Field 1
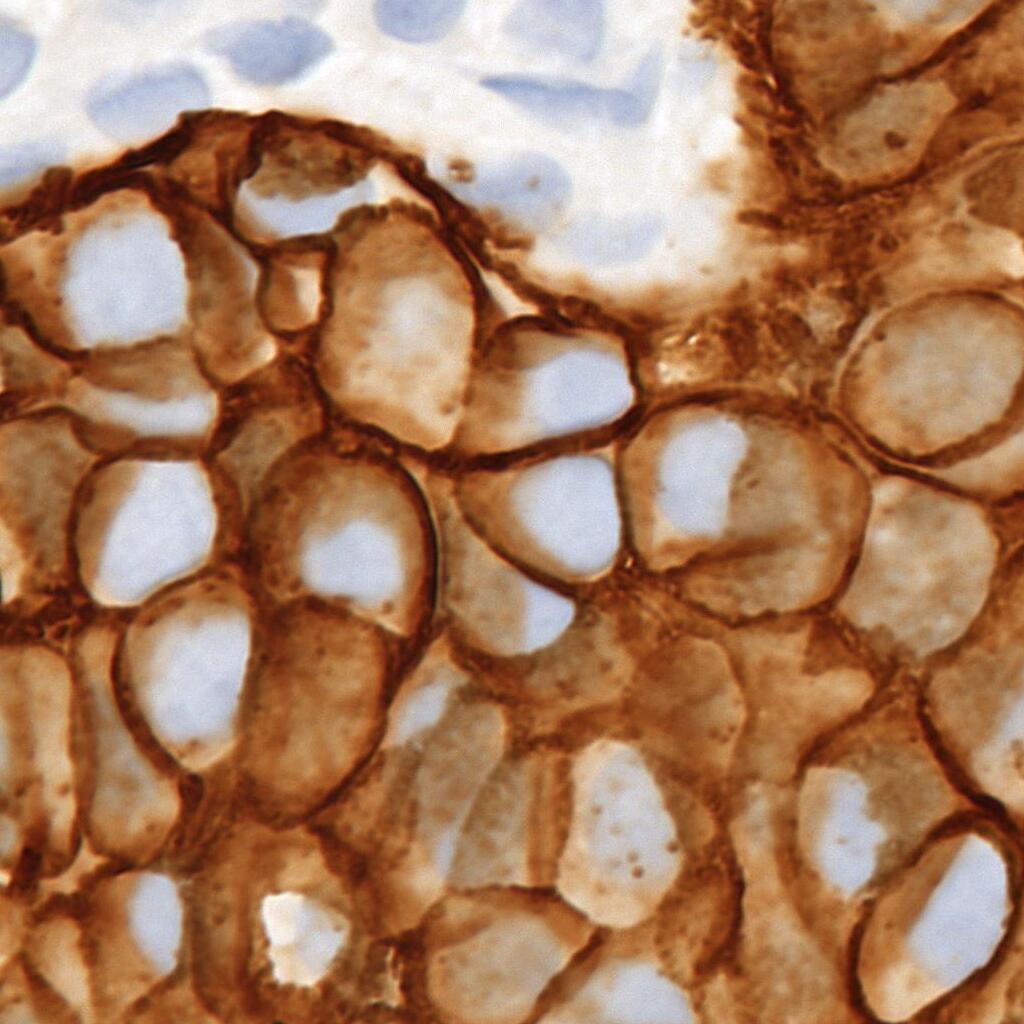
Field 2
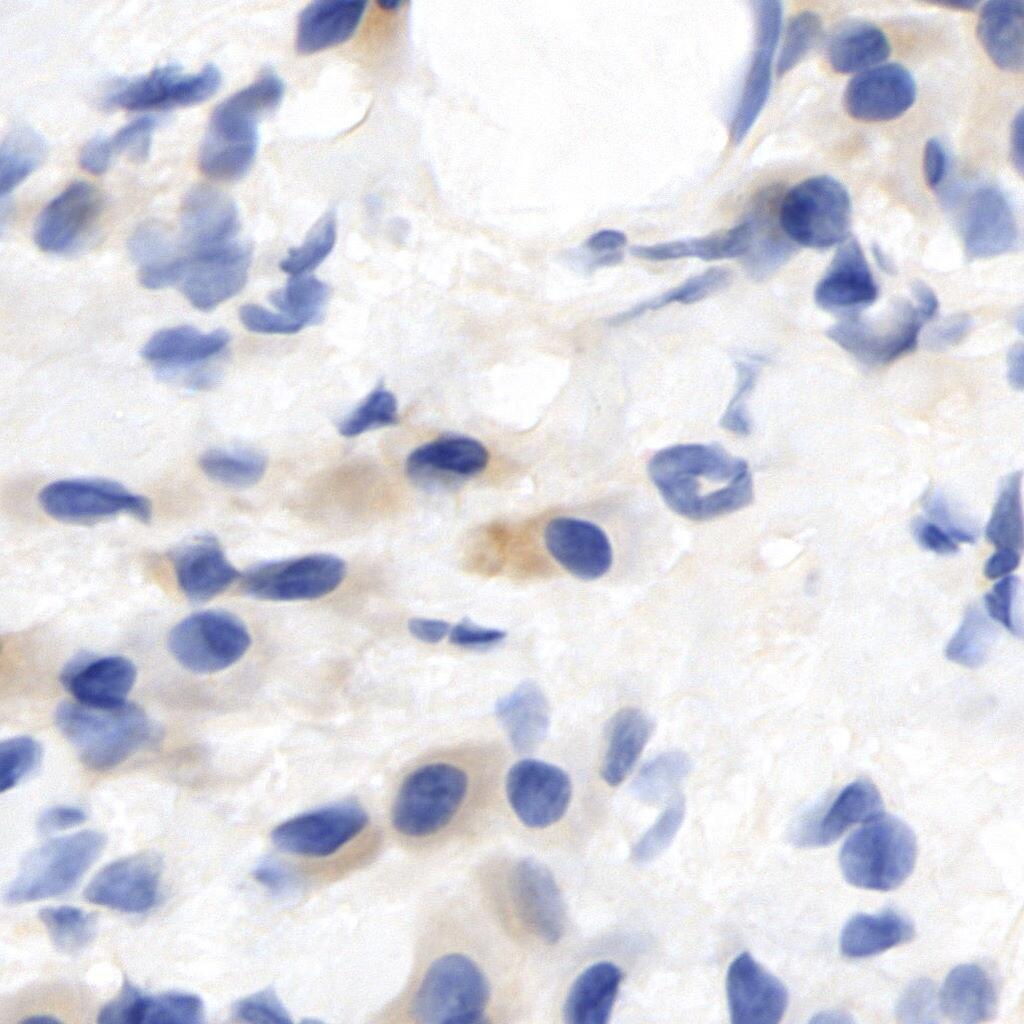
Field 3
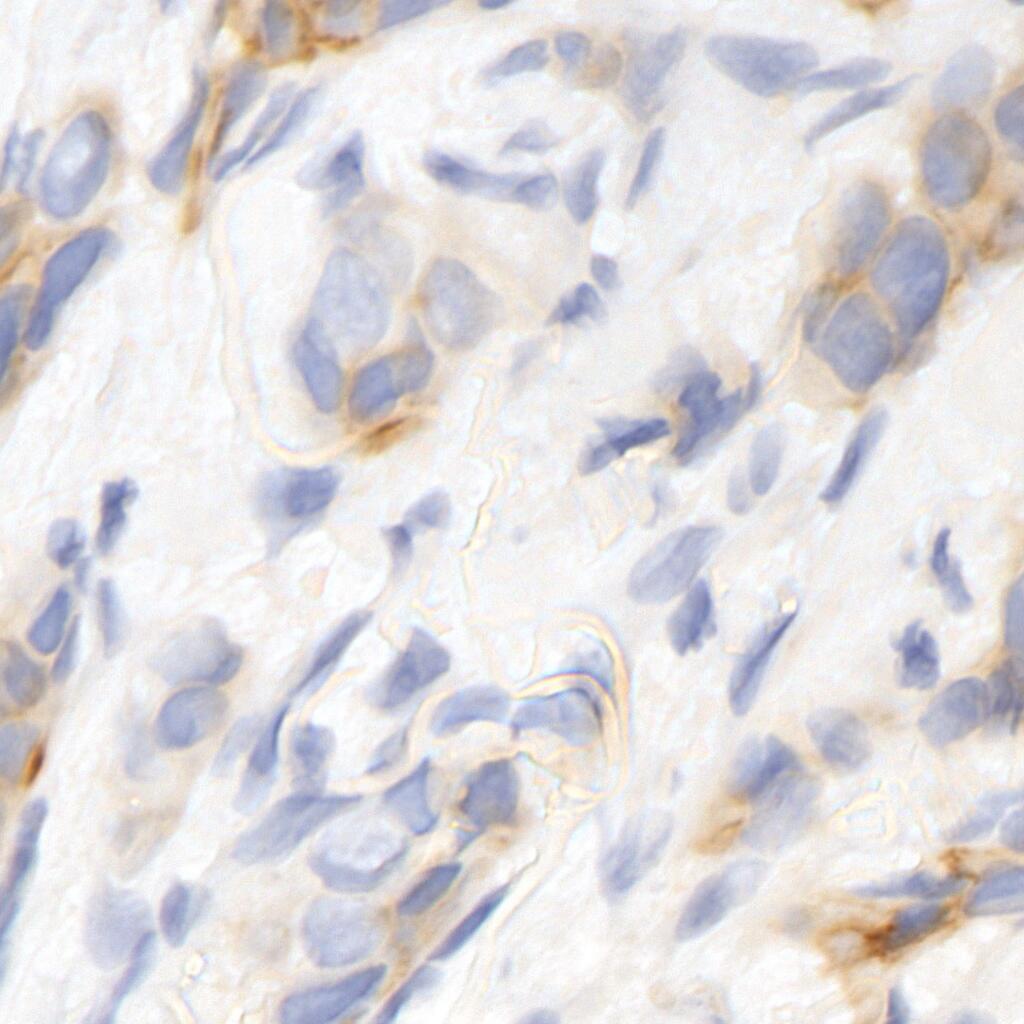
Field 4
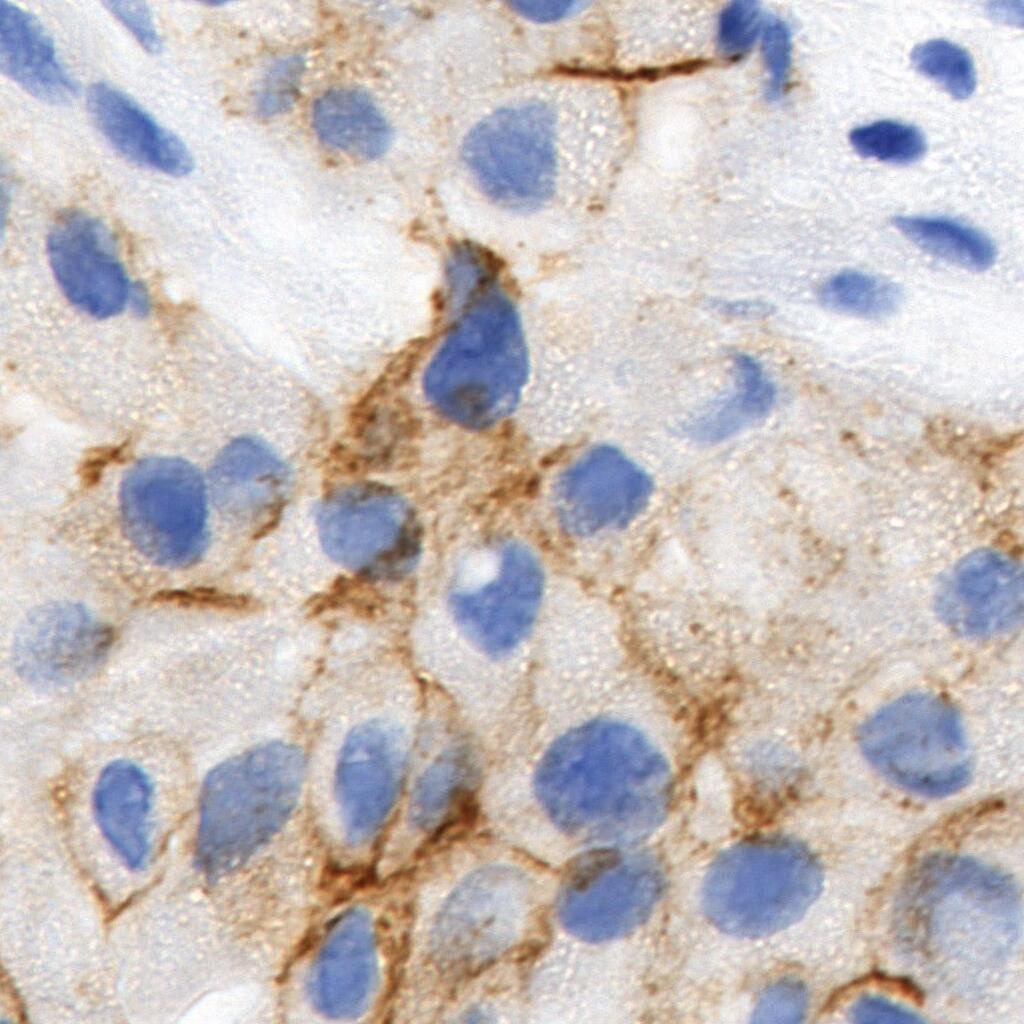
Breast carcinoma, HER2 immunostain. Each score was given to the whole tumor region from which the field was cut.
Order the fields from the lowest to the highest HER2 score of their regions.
Field 2 (0), Field 3 (1+), Field 4 (2+), Field 1 (3+).
Field 1: positive.
Field 2: negative.
Field 3: negative.
Field 4: equivocal.